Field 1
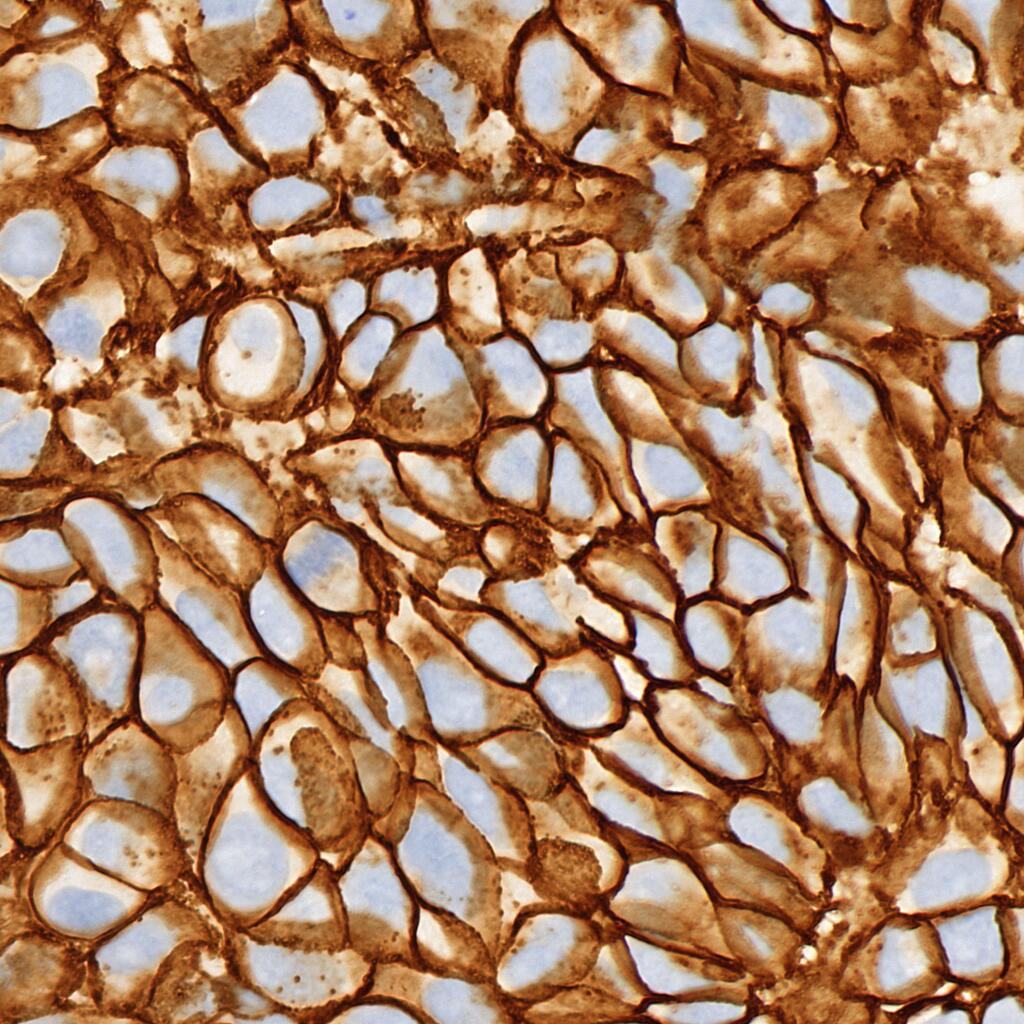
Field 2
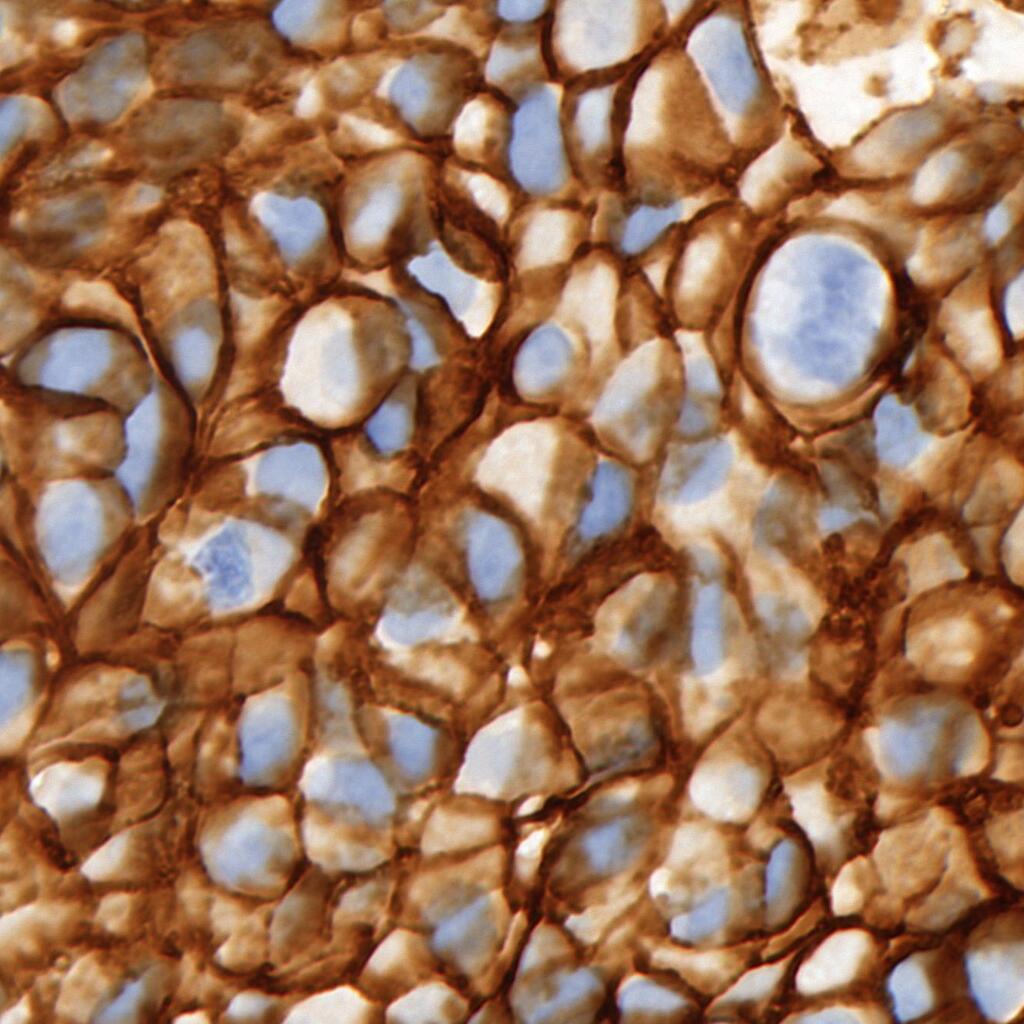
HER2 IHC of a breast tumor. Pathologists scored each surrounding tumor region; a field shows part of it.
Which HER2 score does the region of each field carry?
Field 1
The region is positive for HER2 by immunohistochemistry (score 3+).
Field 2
The region scores 3+, which is positive.